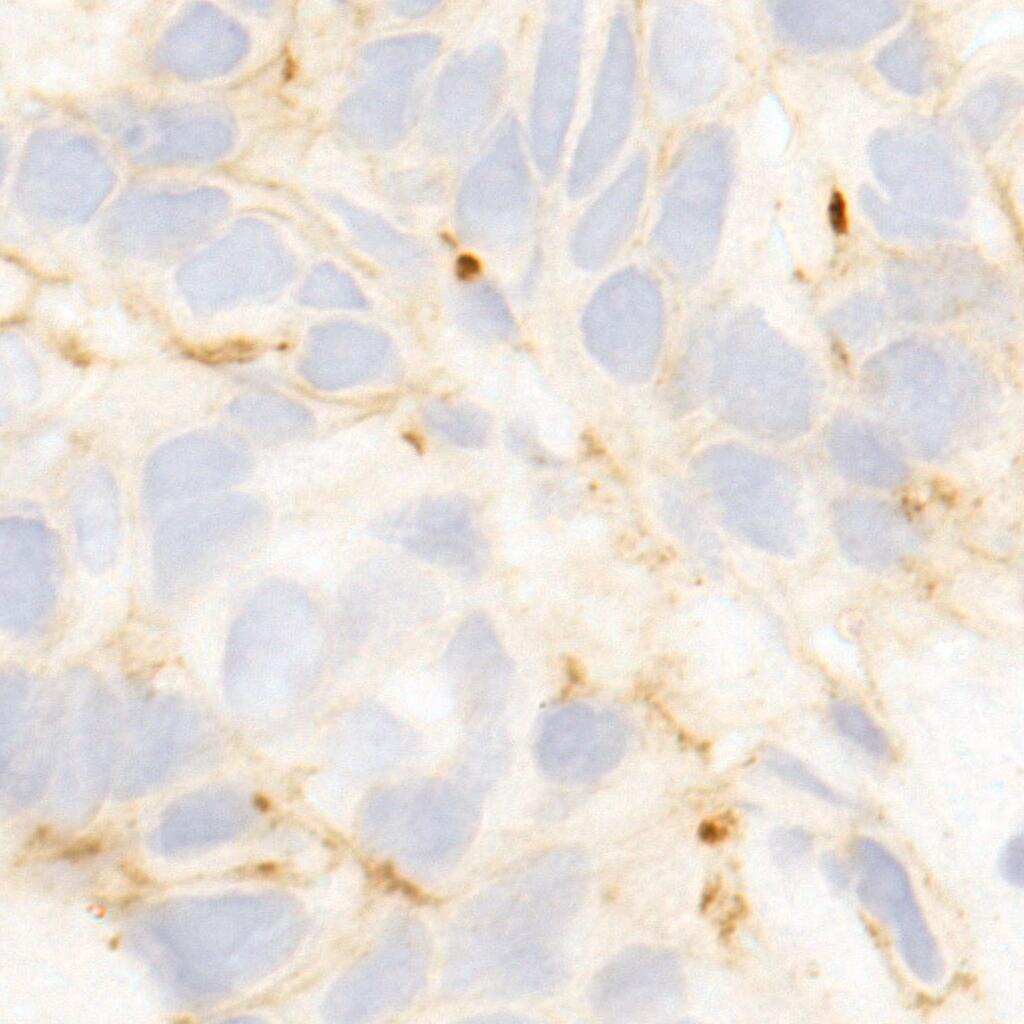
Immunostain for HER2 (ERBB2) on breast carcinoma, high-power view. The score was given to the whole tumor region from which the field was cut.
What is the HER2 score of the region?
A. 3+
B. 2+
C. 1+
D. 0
C. 1+